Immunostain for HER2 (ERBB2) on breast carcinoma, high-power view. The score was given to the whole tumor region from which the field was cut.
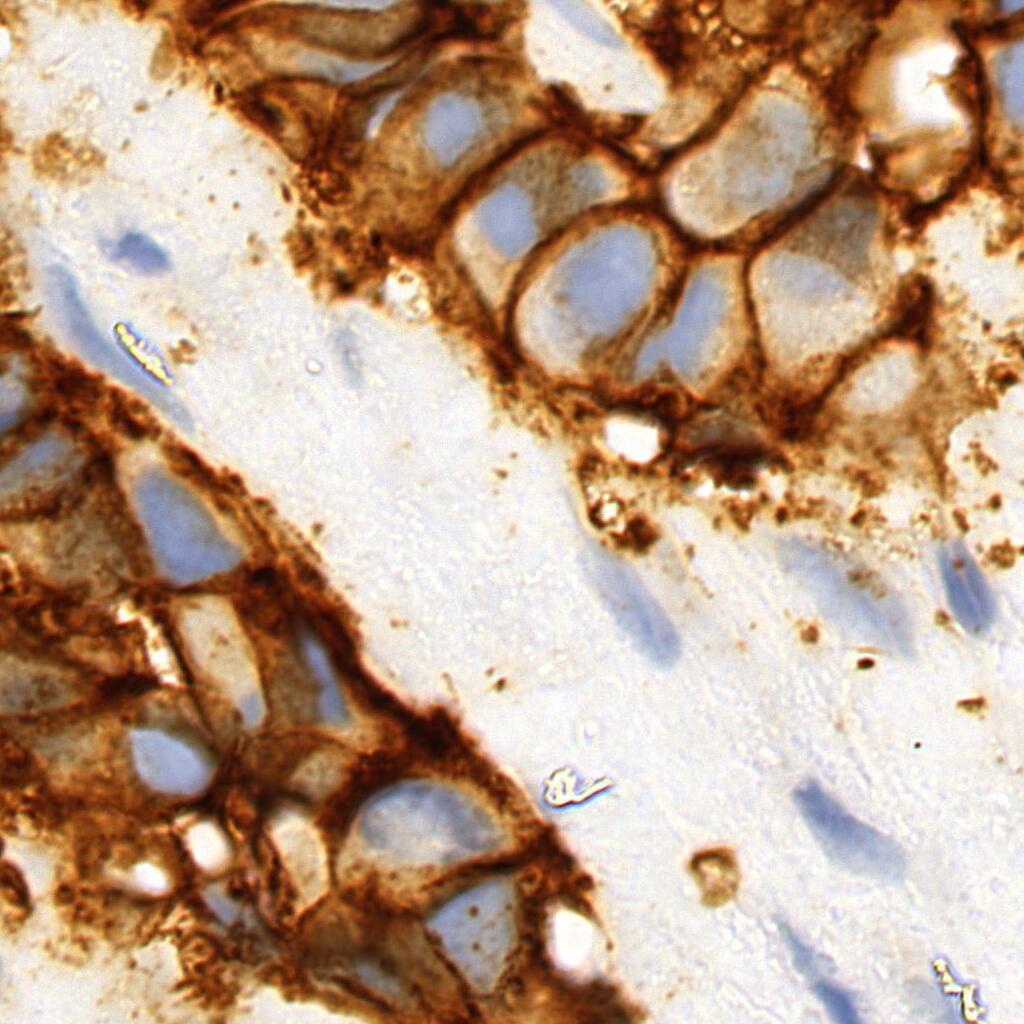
HER2 score of the region: 3+
Interpretation: positive